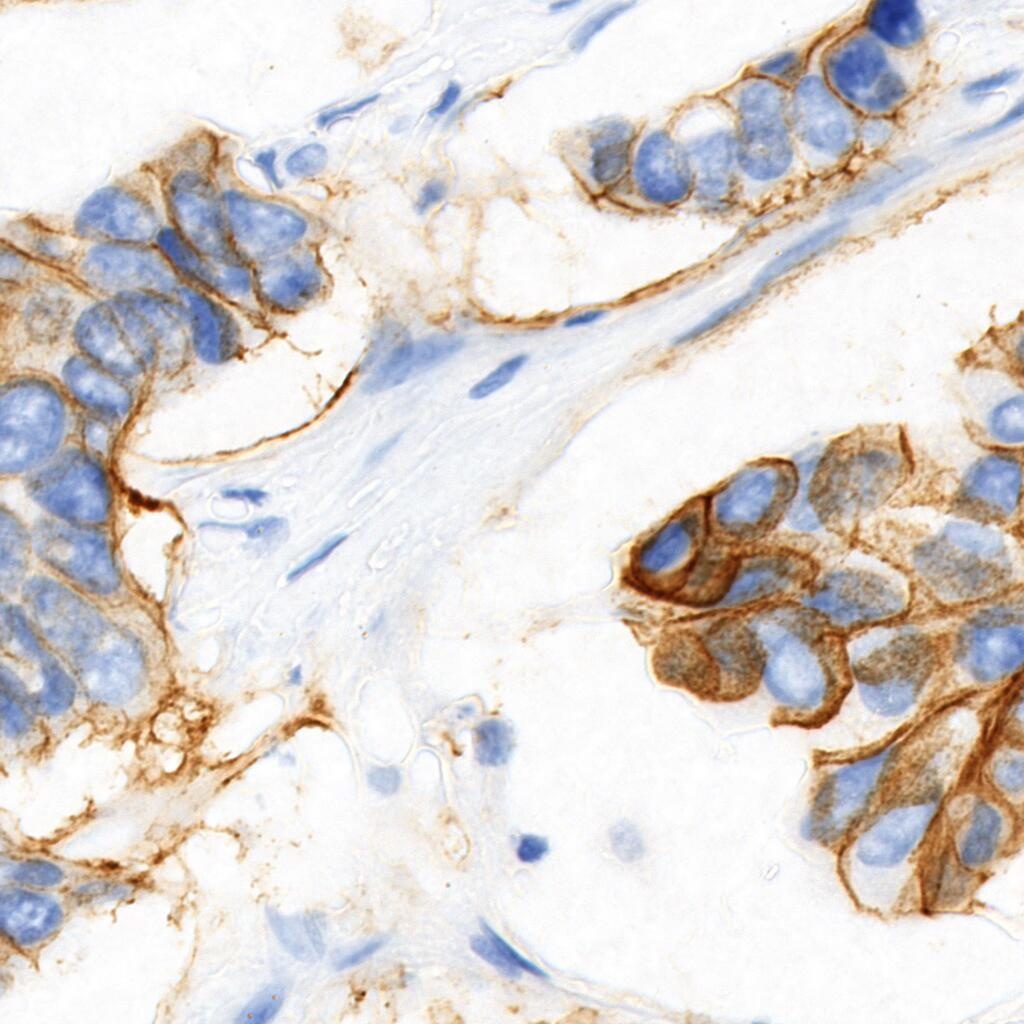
Immunostain for HER2 (ERBB2) on breast carcinoma, high-power view.
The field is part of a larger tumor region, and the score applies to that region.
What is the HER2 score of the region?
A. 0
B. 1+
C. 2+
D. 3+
C. 2+